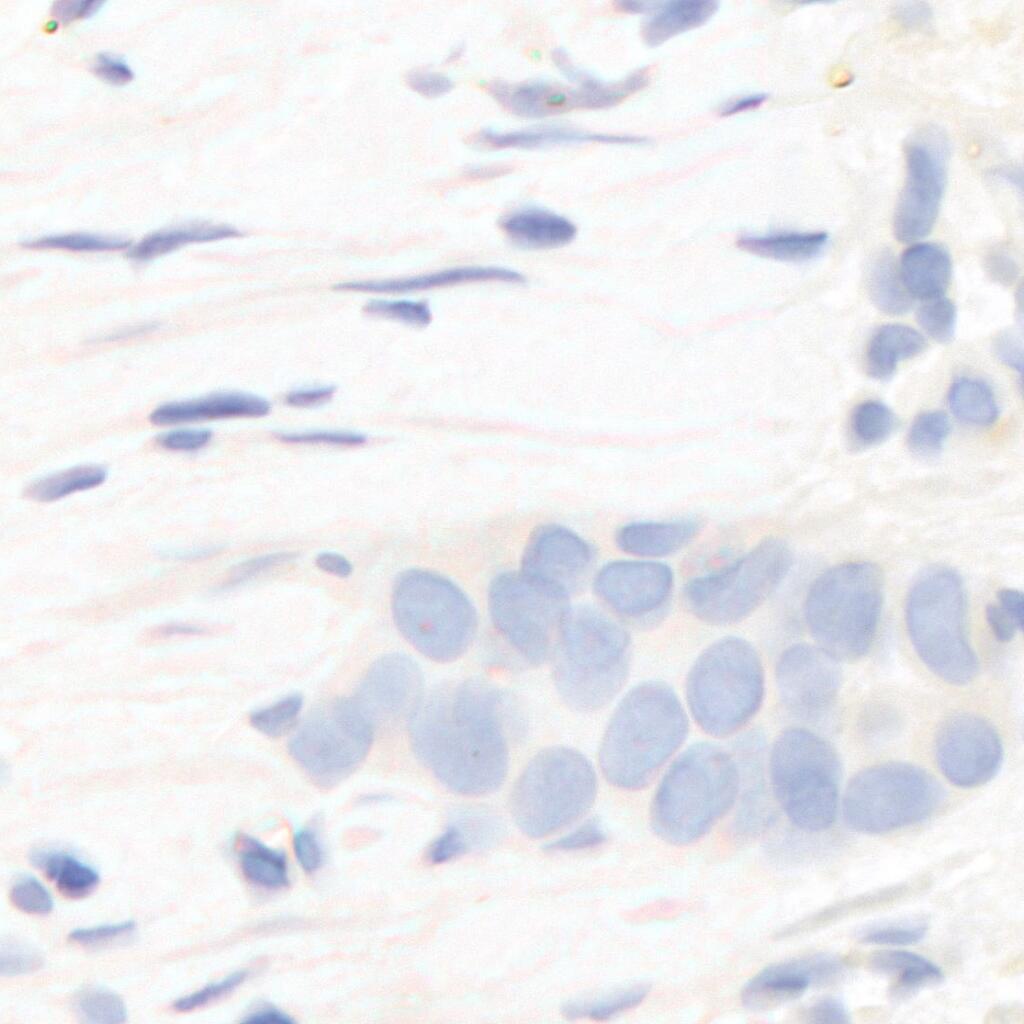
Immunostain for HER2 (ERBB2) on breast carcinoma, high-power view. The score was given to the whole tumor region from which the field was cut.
The region scores 0, which is negative.